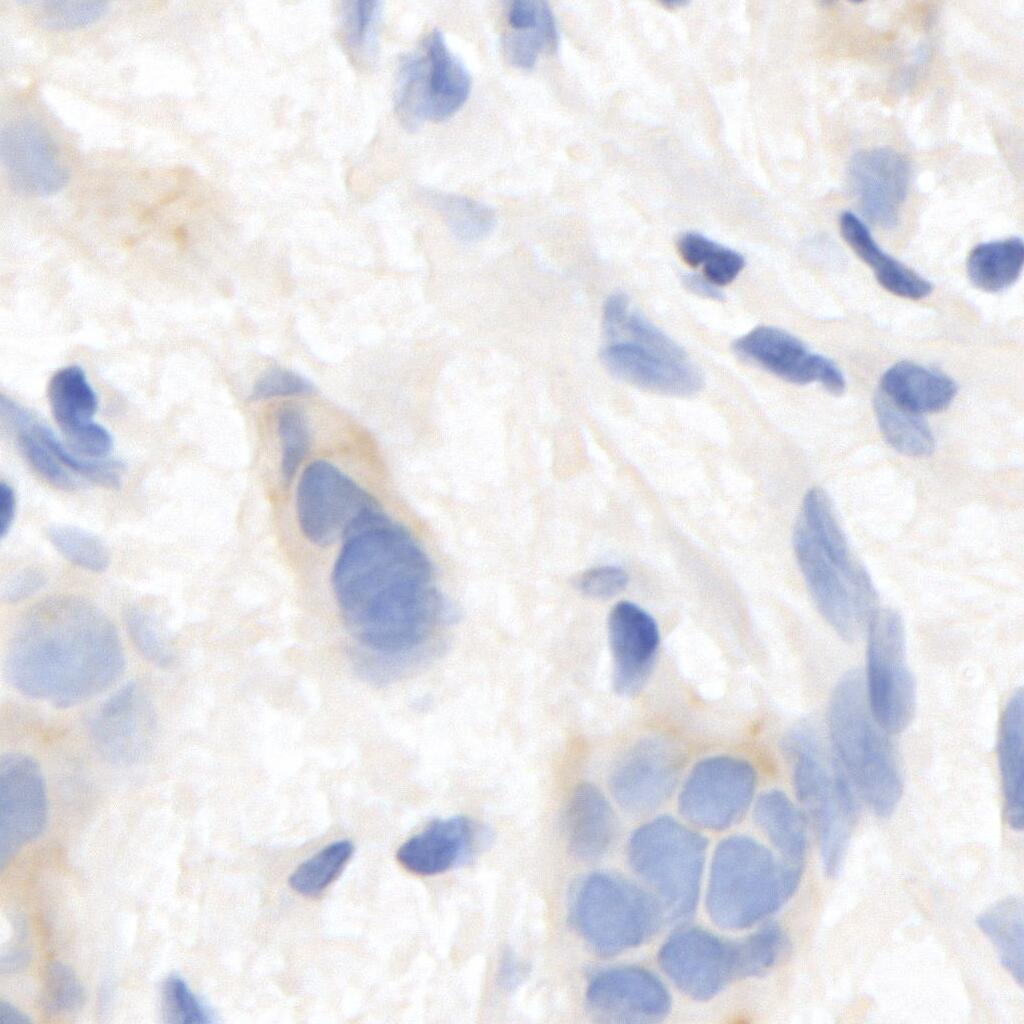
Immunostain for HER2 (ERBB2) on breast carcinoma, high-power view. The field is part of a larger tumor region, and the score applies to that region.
Region's HER2 IHC score: 1+, negative. A patient's HER2 score is read over the whole tumor, not one field.